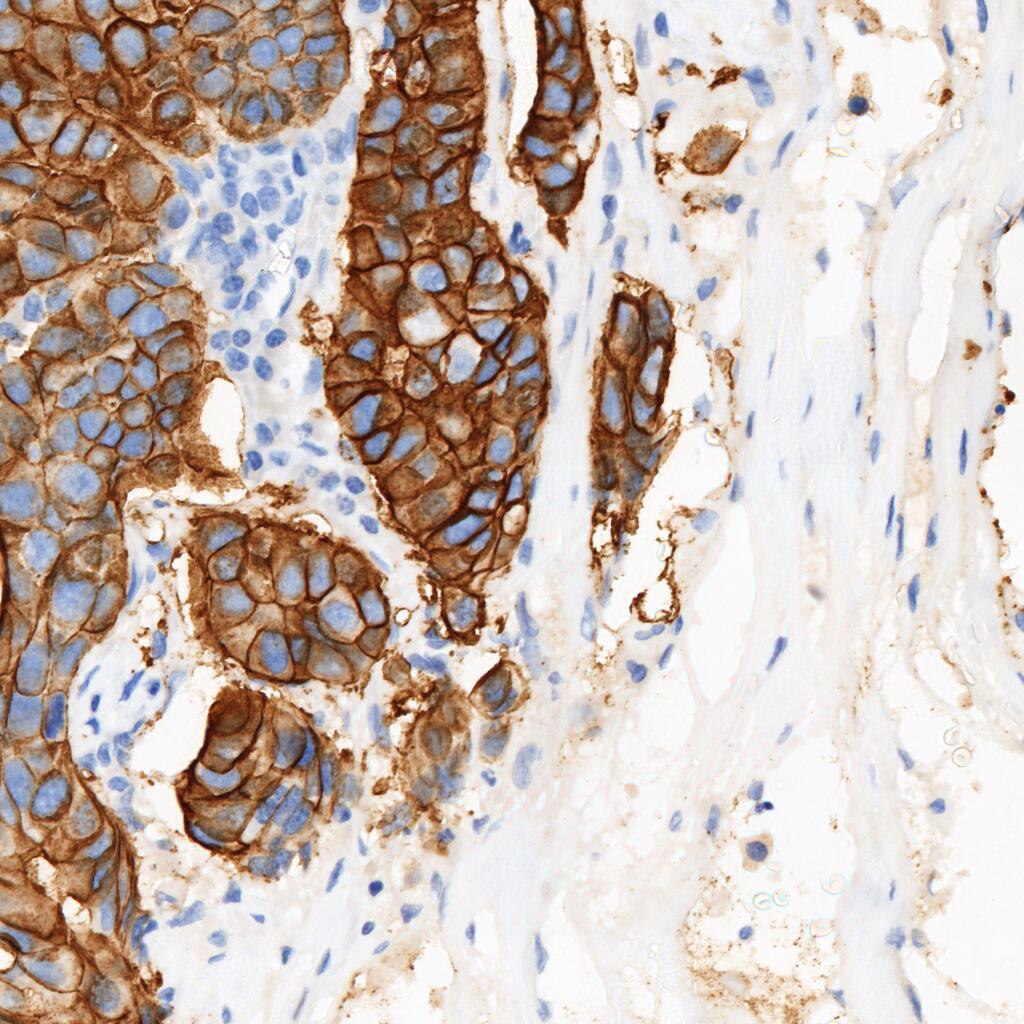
Breast cancer tissue stained for HER2.
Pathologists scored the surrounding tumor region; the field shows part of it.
HER2 score of the region: 3+ (positive).